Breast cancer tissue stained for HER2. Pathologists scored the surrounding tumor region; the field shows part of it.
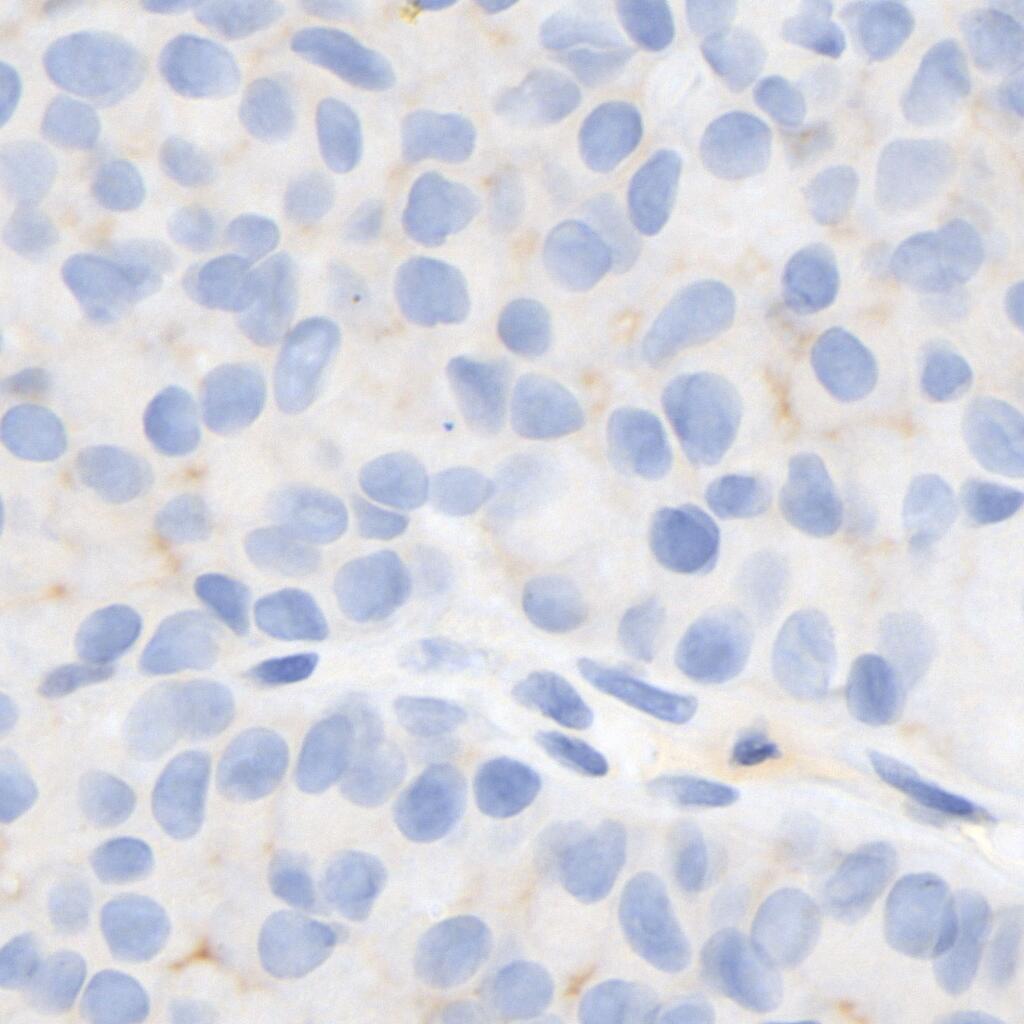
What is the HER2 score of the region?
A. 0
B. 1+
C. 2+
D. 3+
A. 0